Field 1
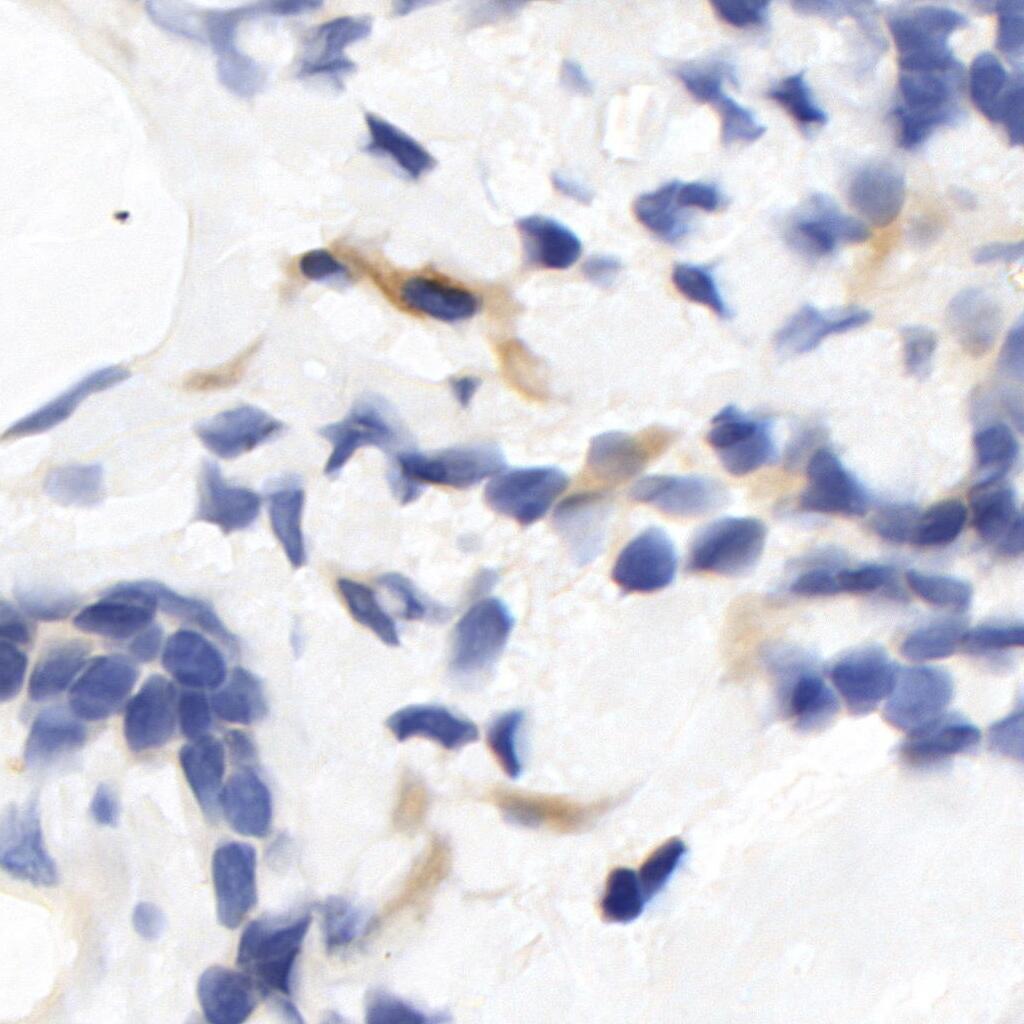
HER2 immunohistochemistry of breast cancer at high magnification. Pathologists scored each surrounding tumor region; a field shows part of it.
Region's HER2 IHC score: 0, negative.
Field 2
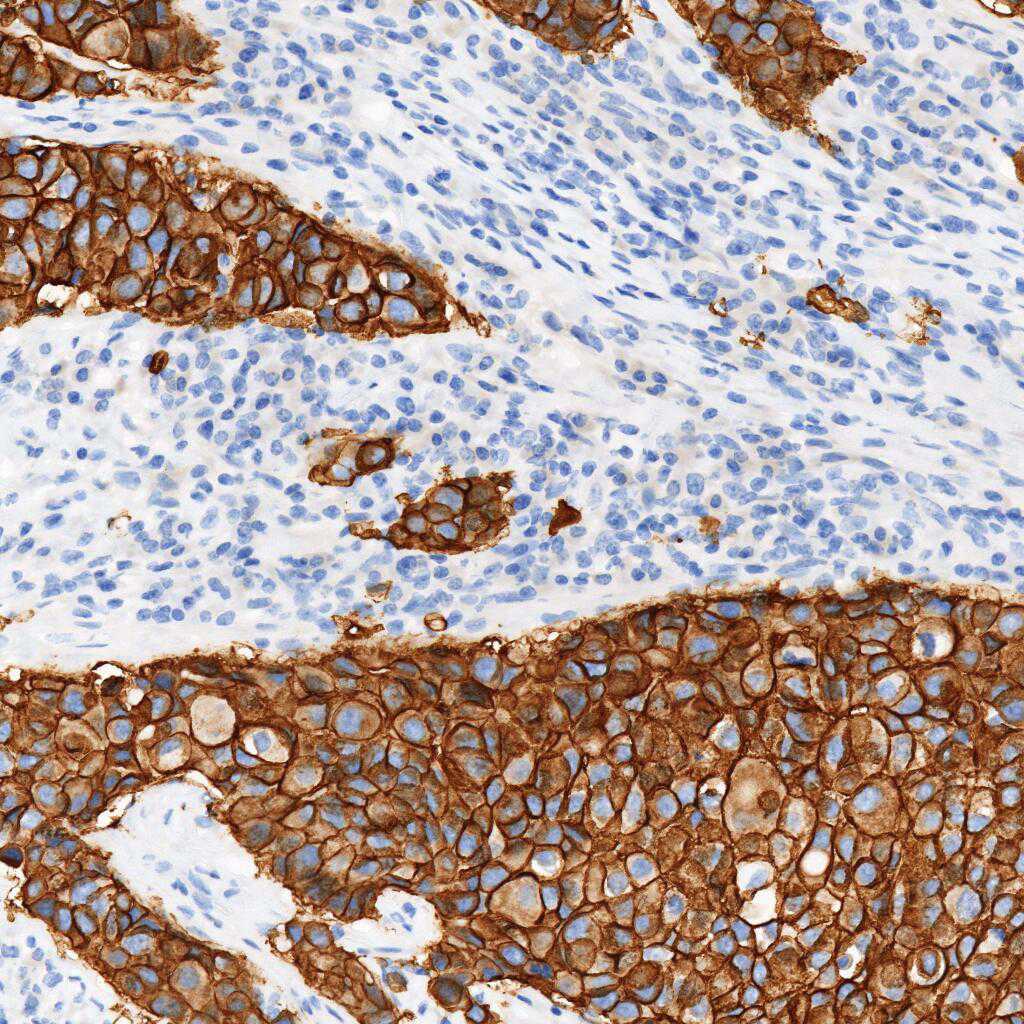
IHC score of the tumor region: 3+, positive.